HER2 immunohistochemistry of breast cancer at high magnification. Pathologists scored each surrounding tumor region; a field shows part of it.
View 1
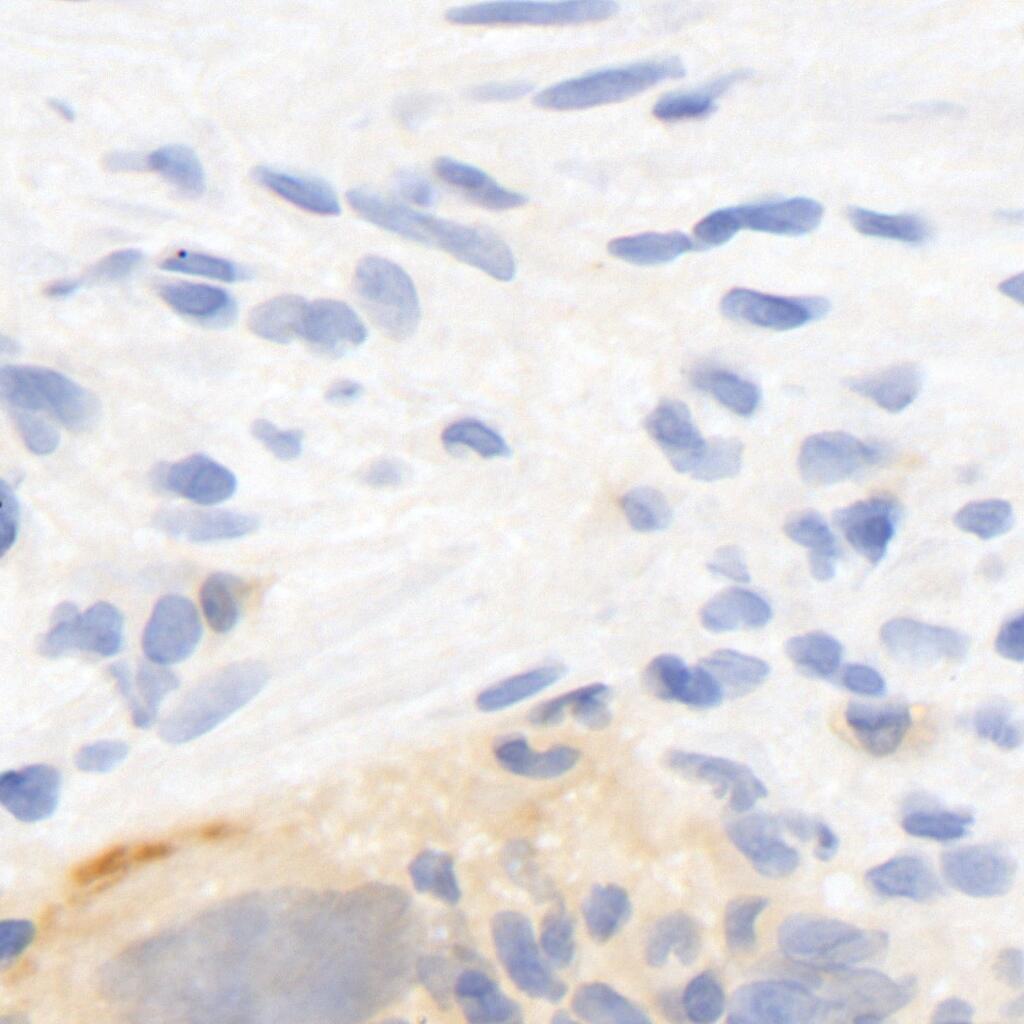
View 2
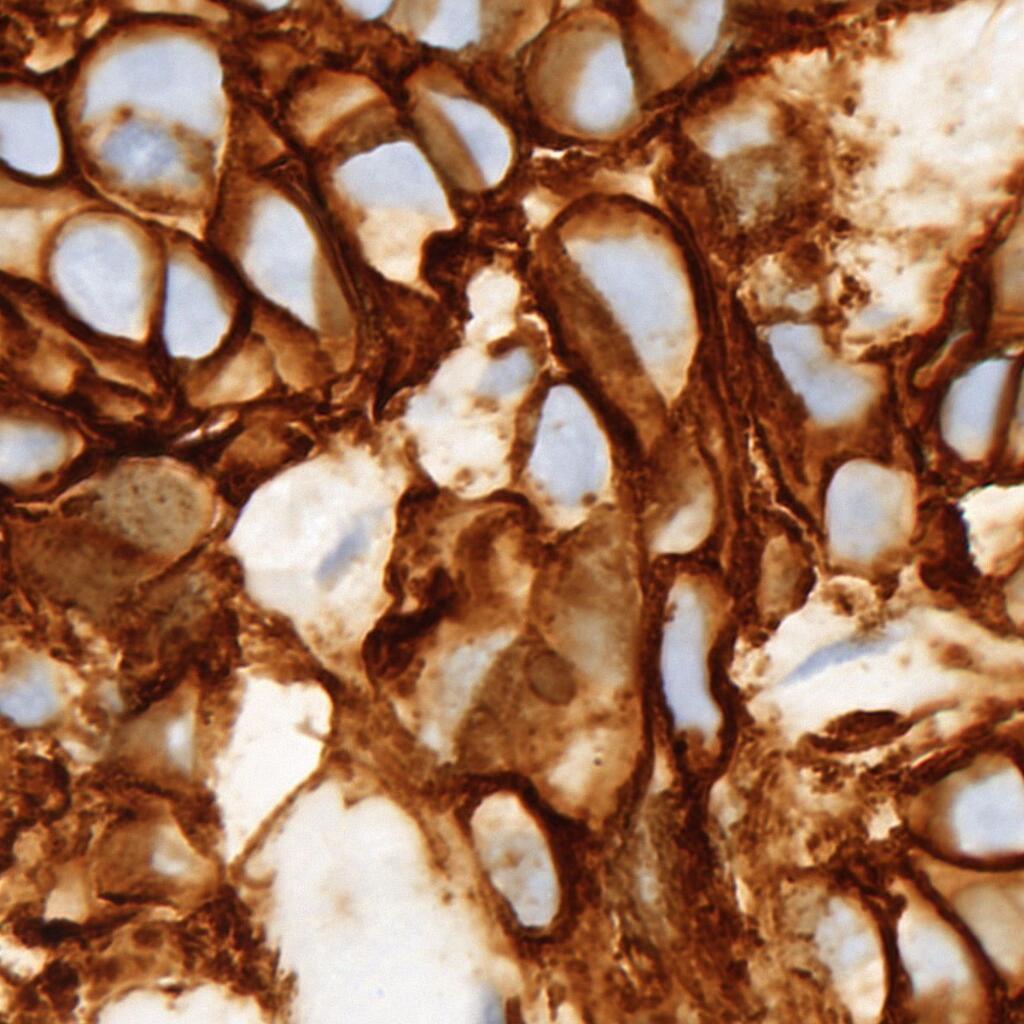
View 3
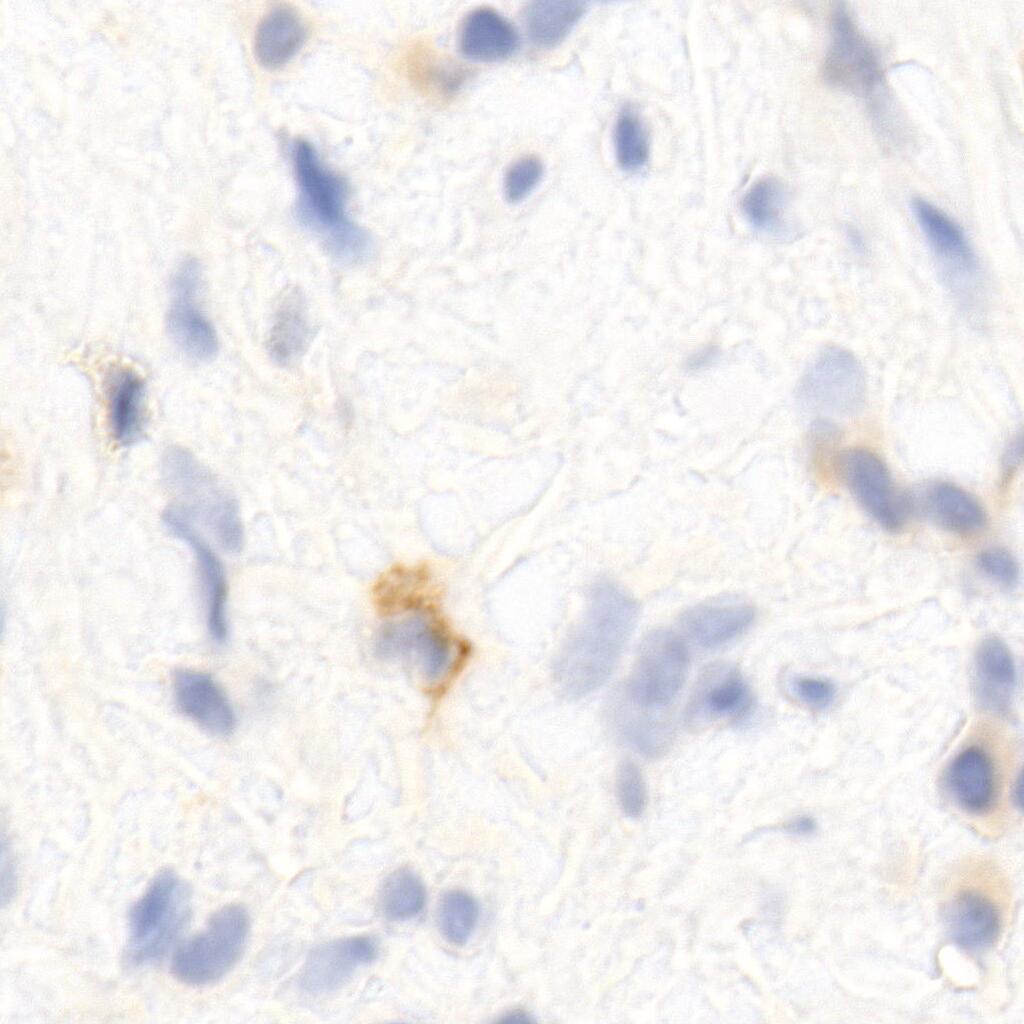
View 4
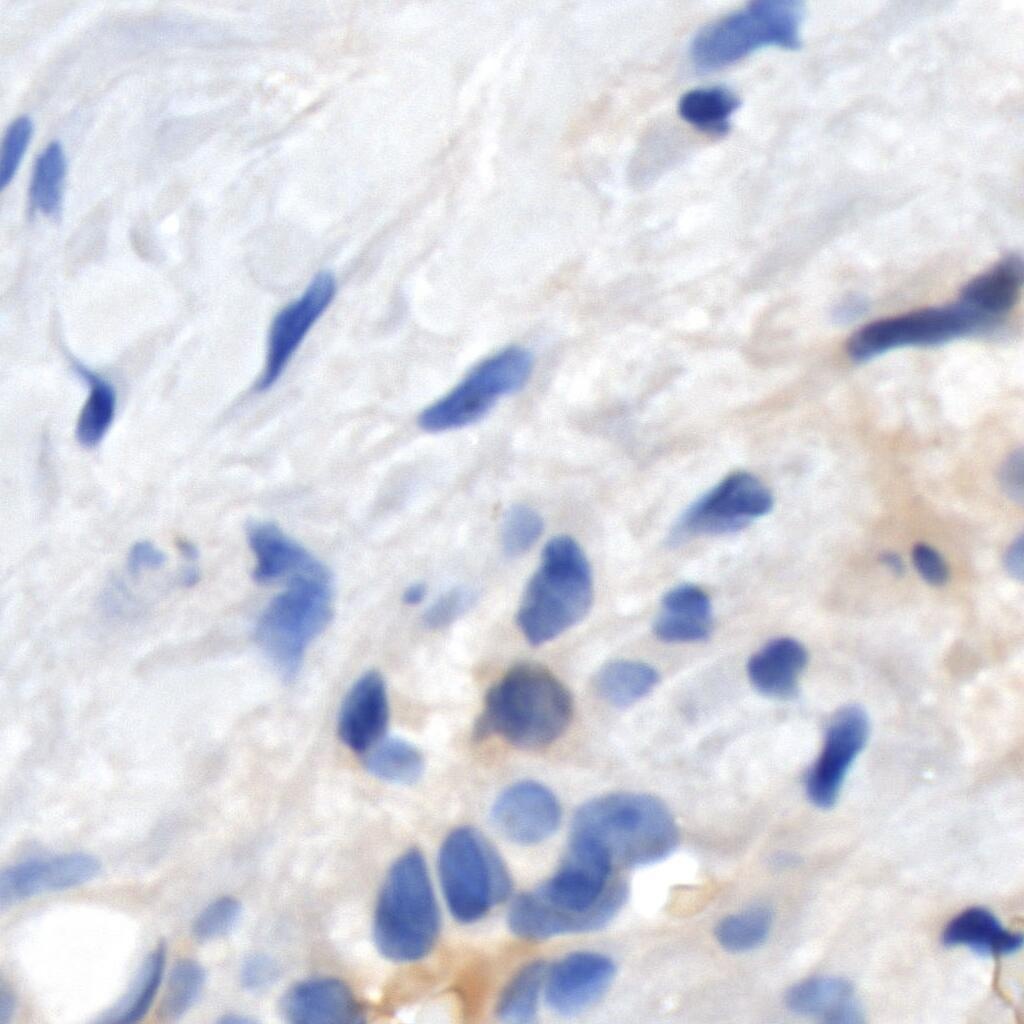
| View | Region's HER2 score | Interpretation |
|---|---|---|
| 1 | 0 | negative |
| 2 | 3+ | positive |
| 3 | 1+ | negative |
| 4 | 0 | negative |